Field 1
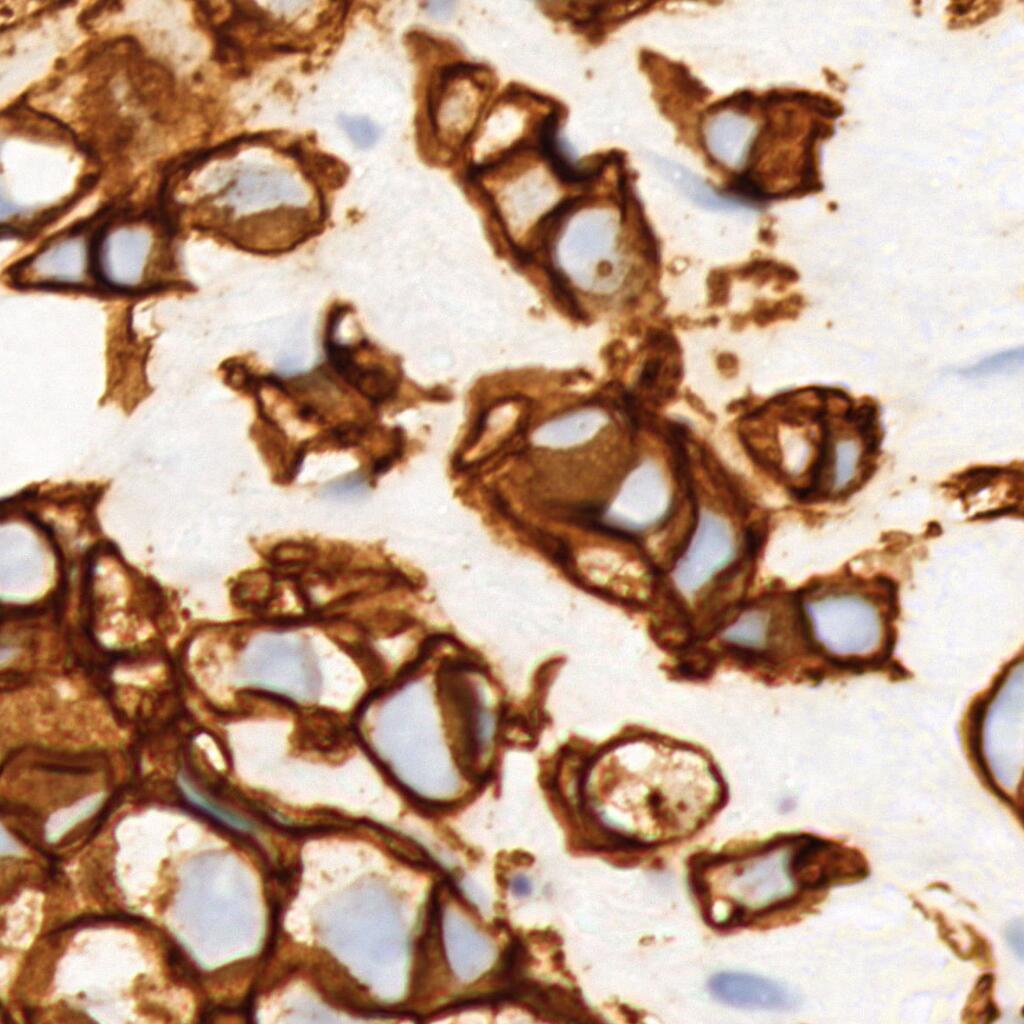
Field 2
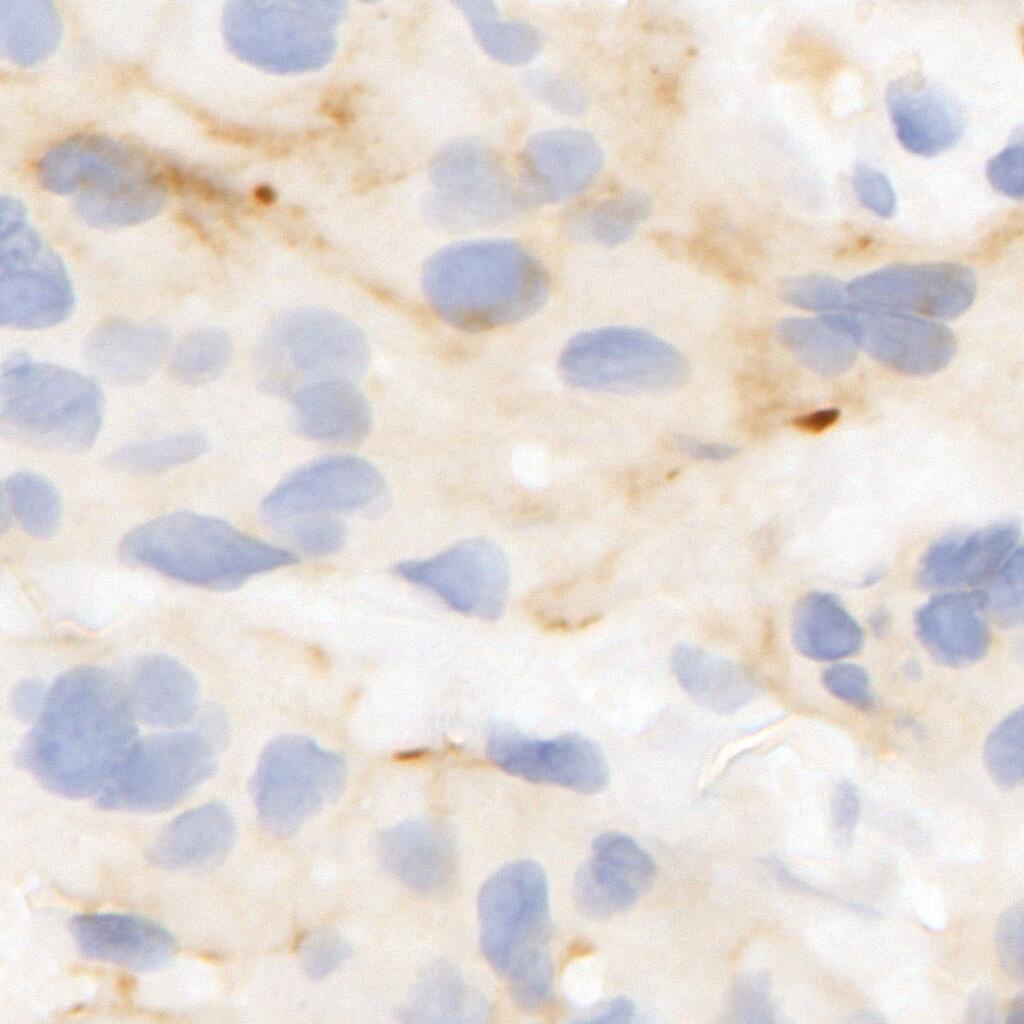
HER2 immunohistochemistry of breast cancer at high magnification.
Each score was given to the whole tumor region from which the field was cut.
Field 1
{"region_her2_ihc_score": "3+", "interpretation": "positive"}
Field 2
{"region_her2_score": "1+", "interpretation": "negative"}